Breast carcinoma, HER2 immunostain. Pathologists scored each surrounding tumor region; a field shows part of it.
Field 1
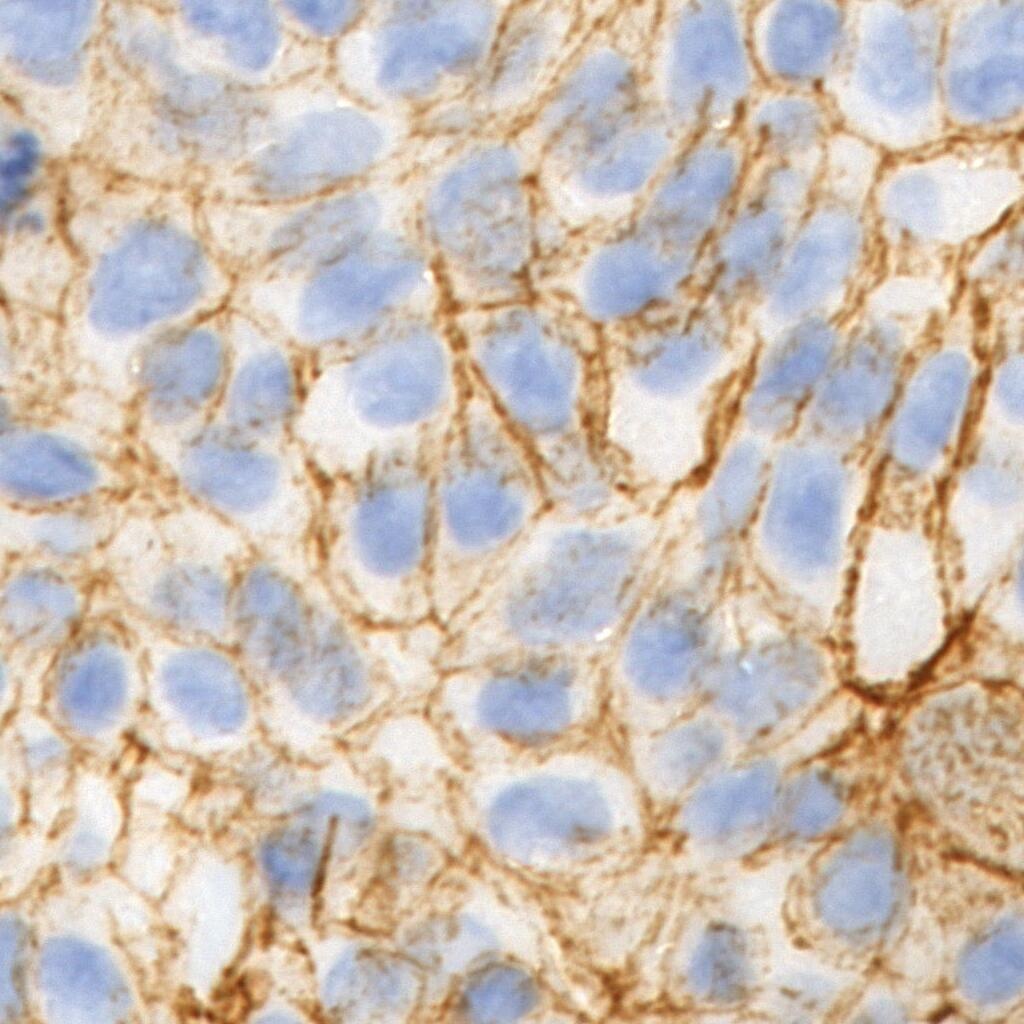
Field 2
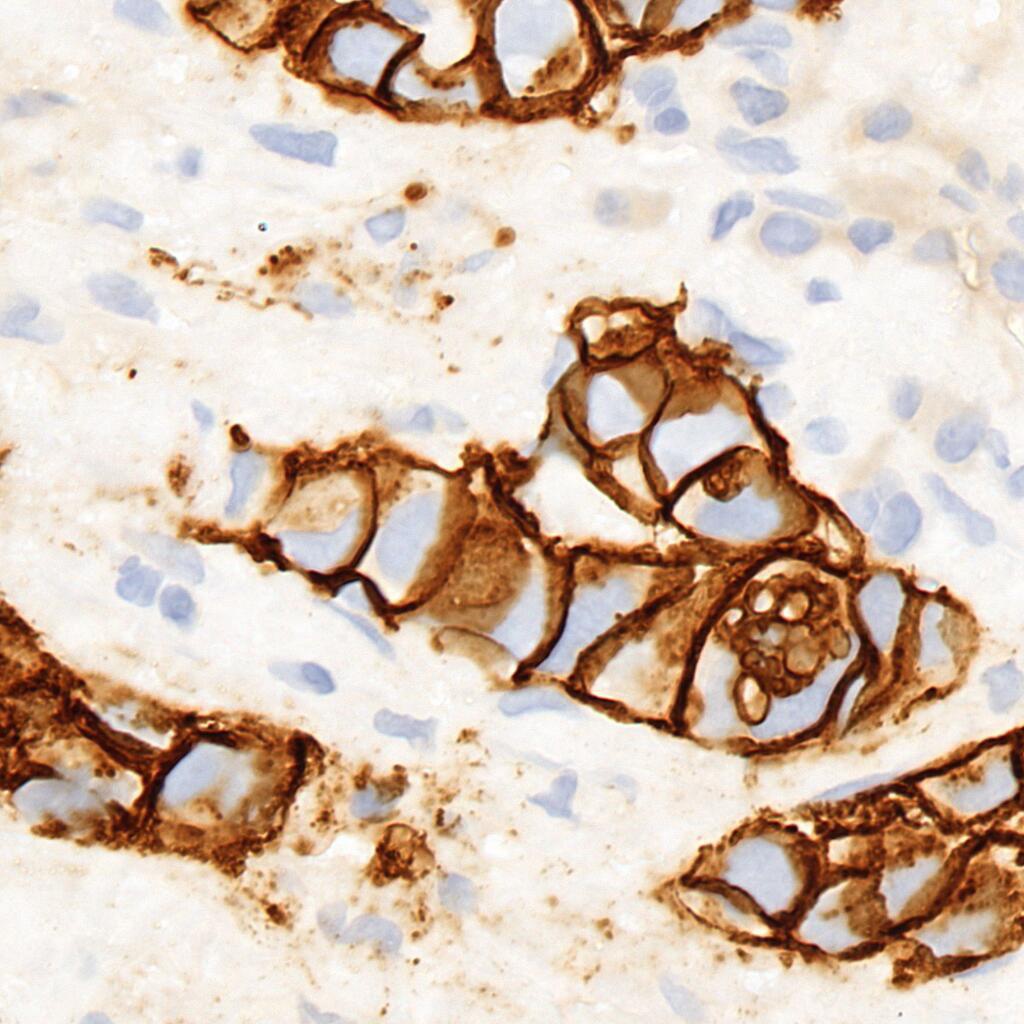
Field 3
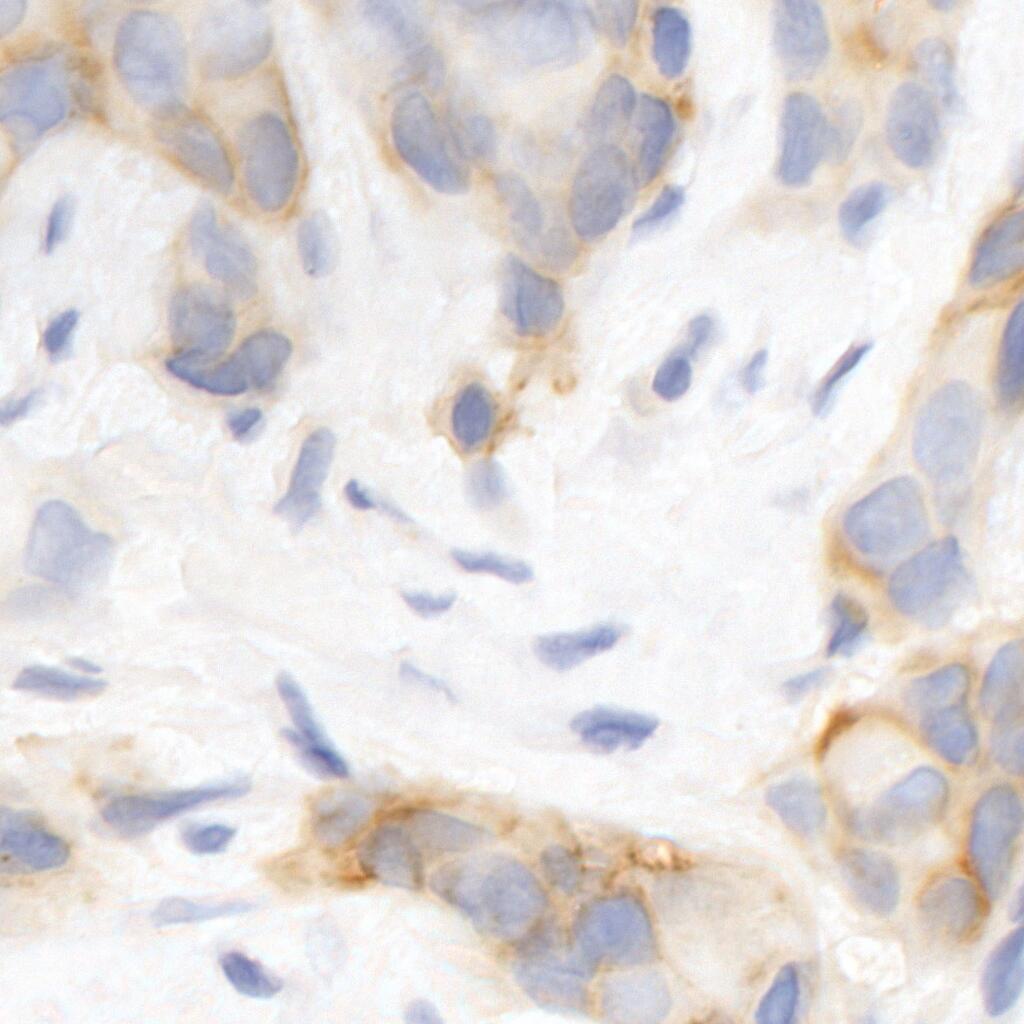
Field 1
{"region_her2_score": "2+", "interpretation": "equivocal"}
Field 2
{"region_her2_score": "3+", "interpretation": "positive"}
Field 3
{"region_her2_score": "1+", "interpretation": "negative"}